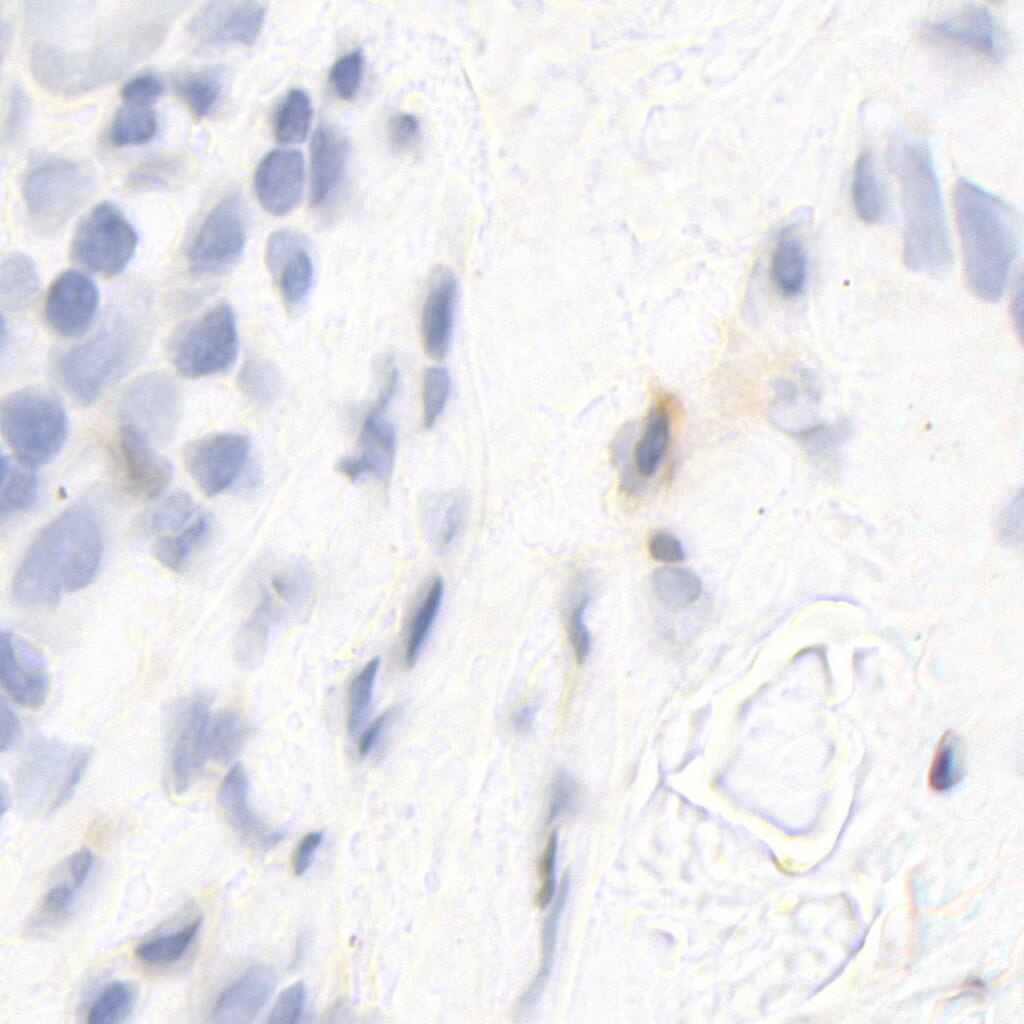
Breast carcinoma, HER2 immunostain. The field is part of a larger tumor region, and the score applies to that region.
{"region_her2_ihc_score": "0", "interpretation": "negative"}